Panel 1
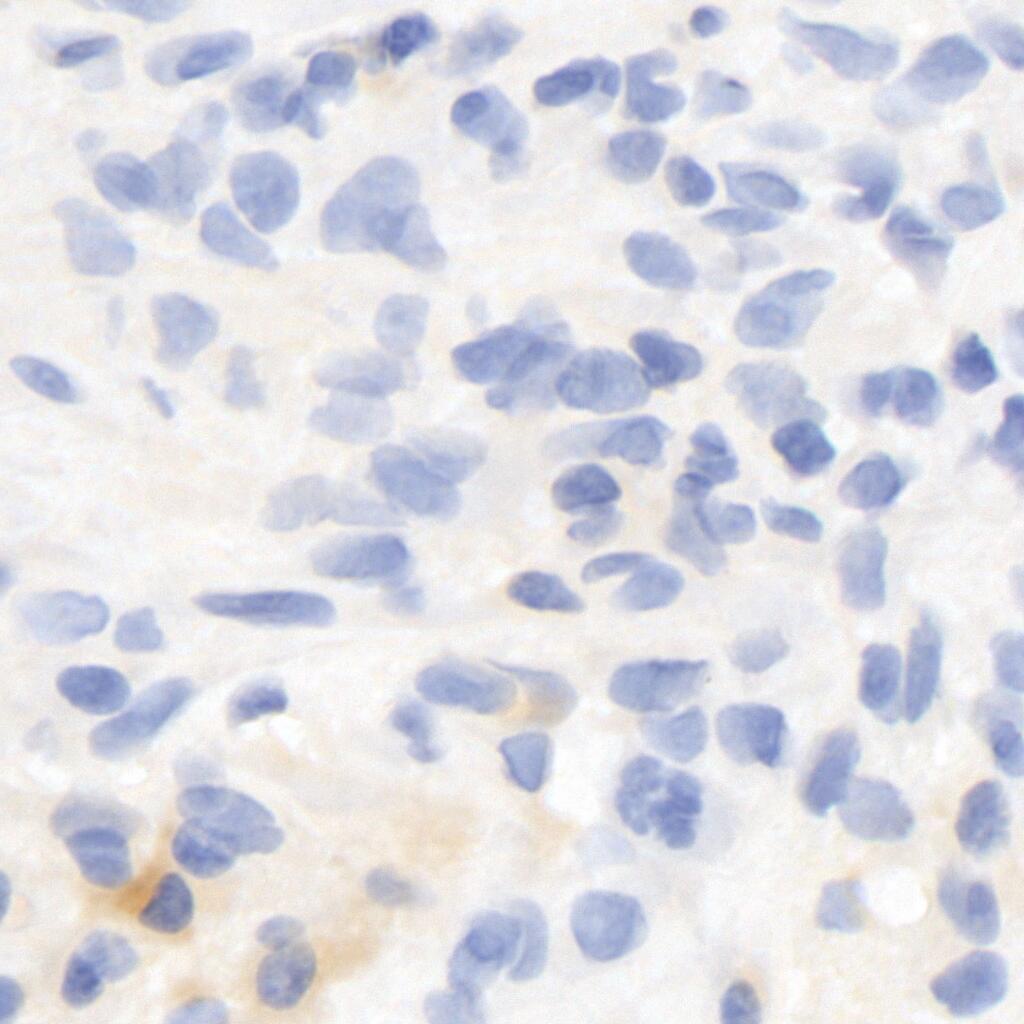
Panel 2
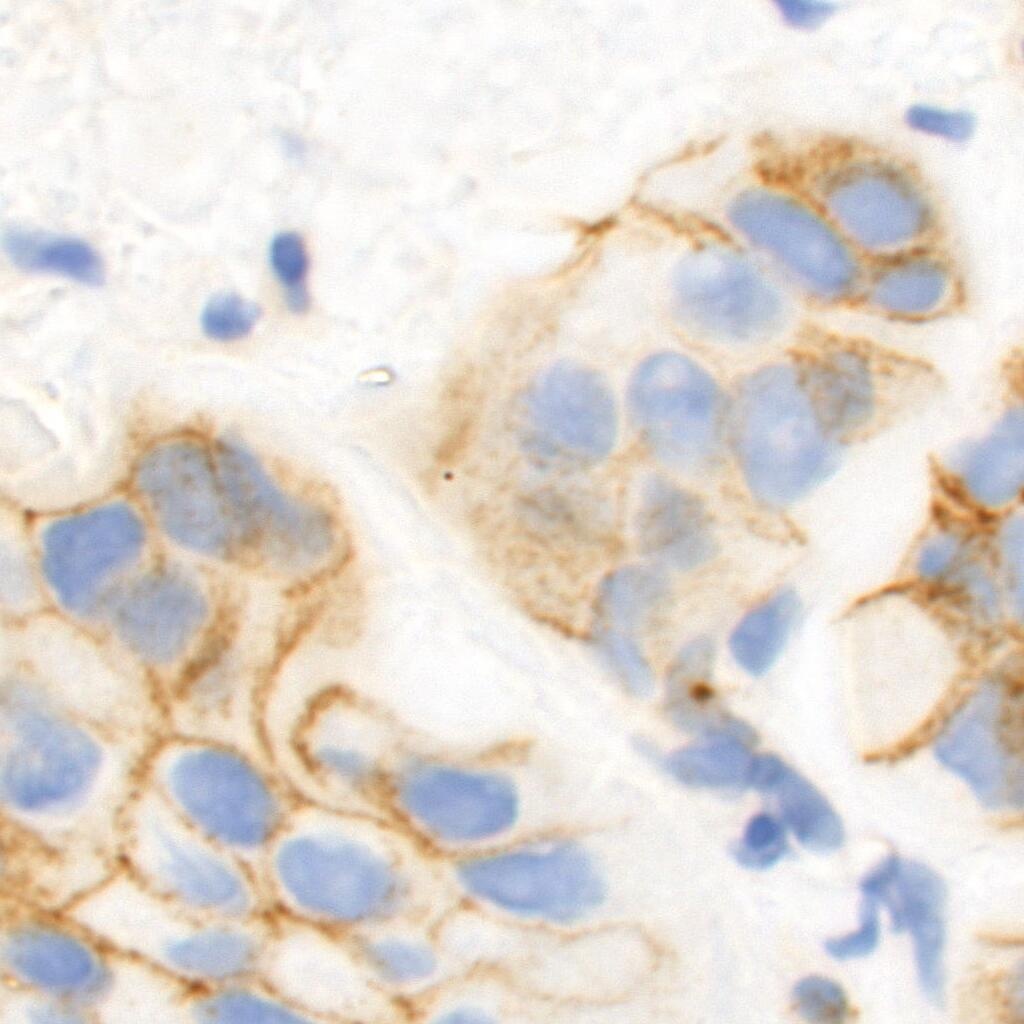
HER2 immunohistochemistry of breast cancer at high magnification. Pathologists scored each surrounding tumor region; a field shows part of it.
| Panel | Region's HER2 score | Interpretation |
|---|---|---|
| 1 | 0 | negative |
| 2 | 2+ | equivocal |